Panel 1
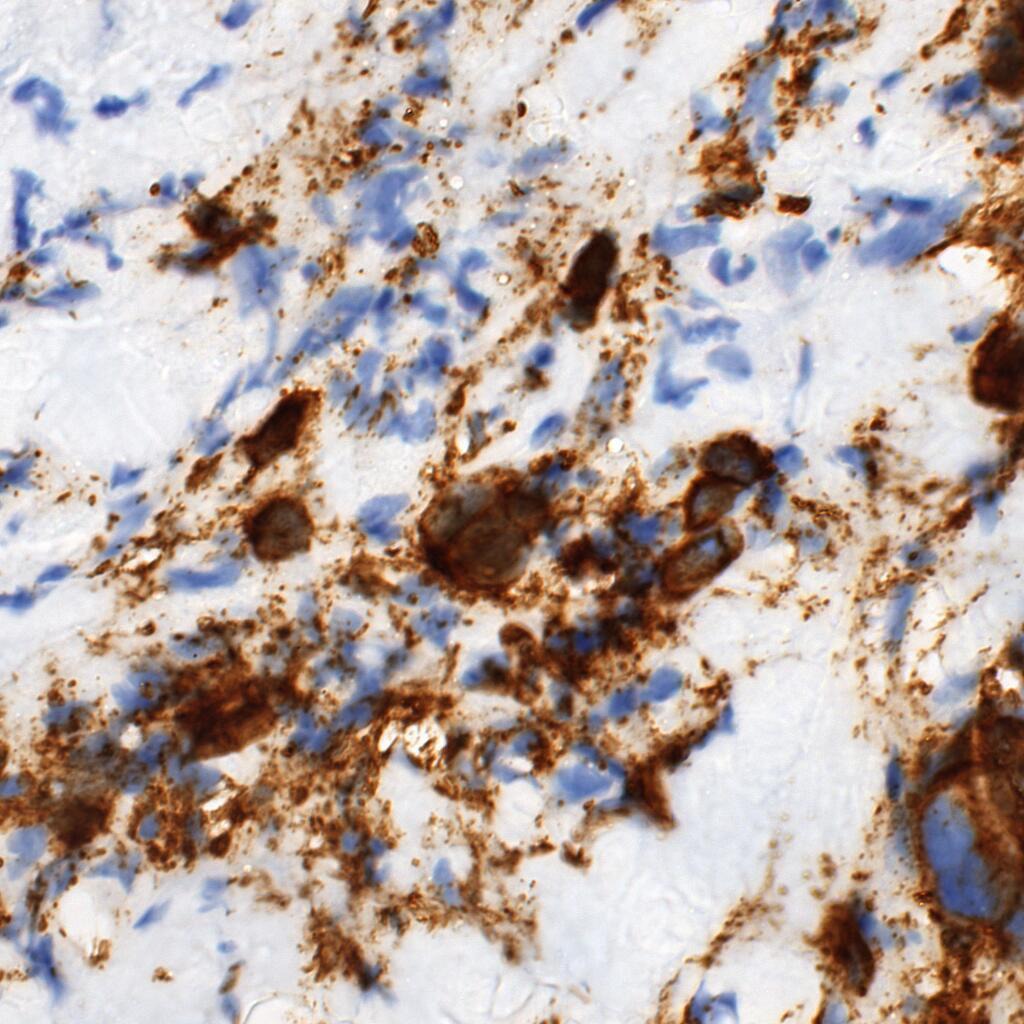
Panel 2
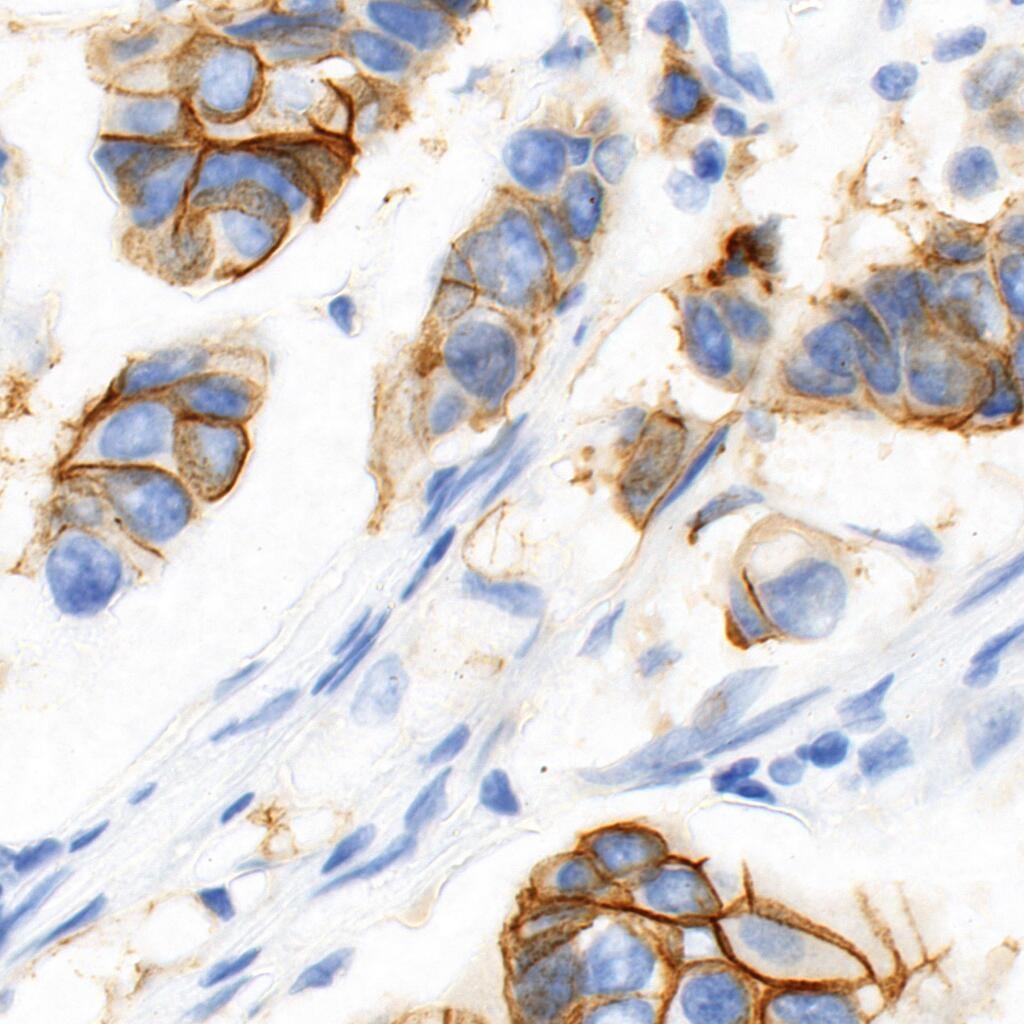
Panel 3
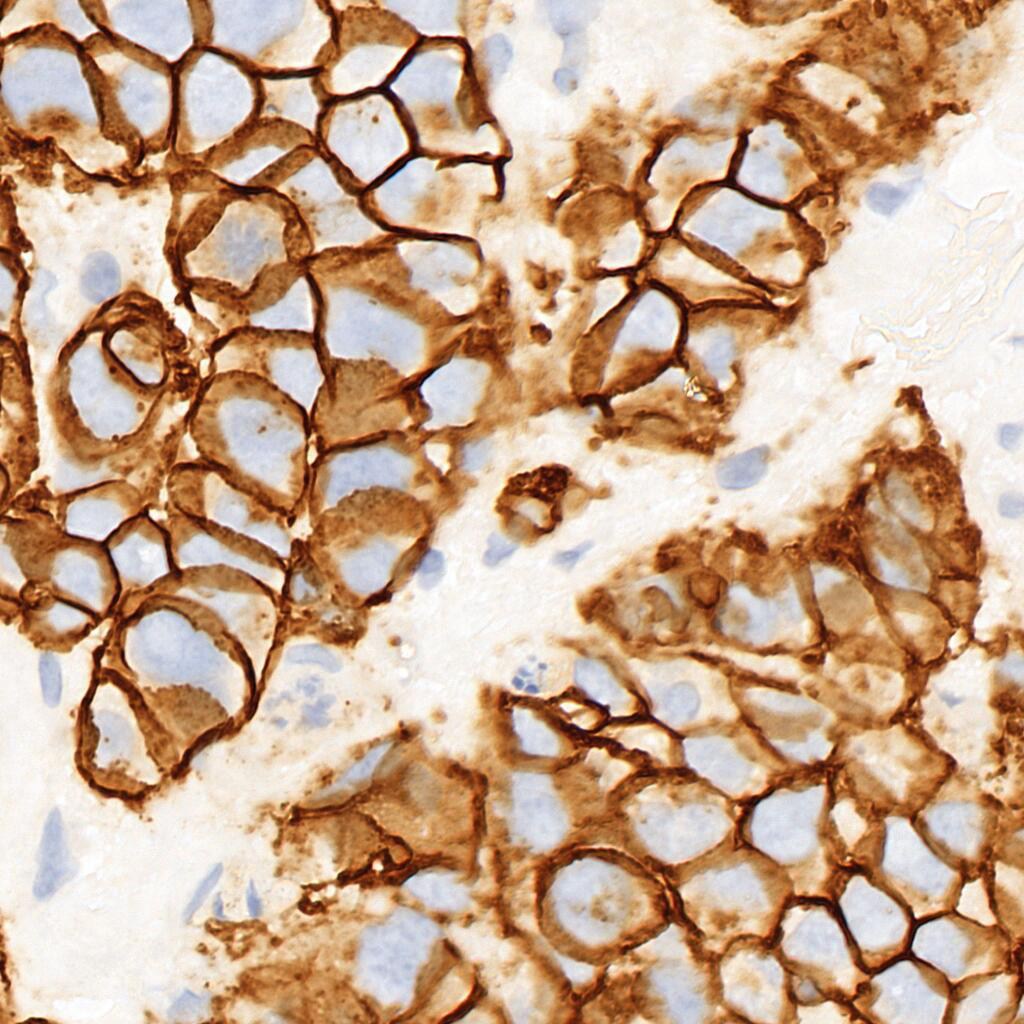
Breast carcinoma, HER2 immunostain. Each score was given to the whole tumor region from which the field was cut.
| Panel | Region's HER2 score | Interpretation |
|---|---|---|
| 1 | 3+ | positive |
| 2 | 2+ | equivocal |
| 3 | 3+ | positive |